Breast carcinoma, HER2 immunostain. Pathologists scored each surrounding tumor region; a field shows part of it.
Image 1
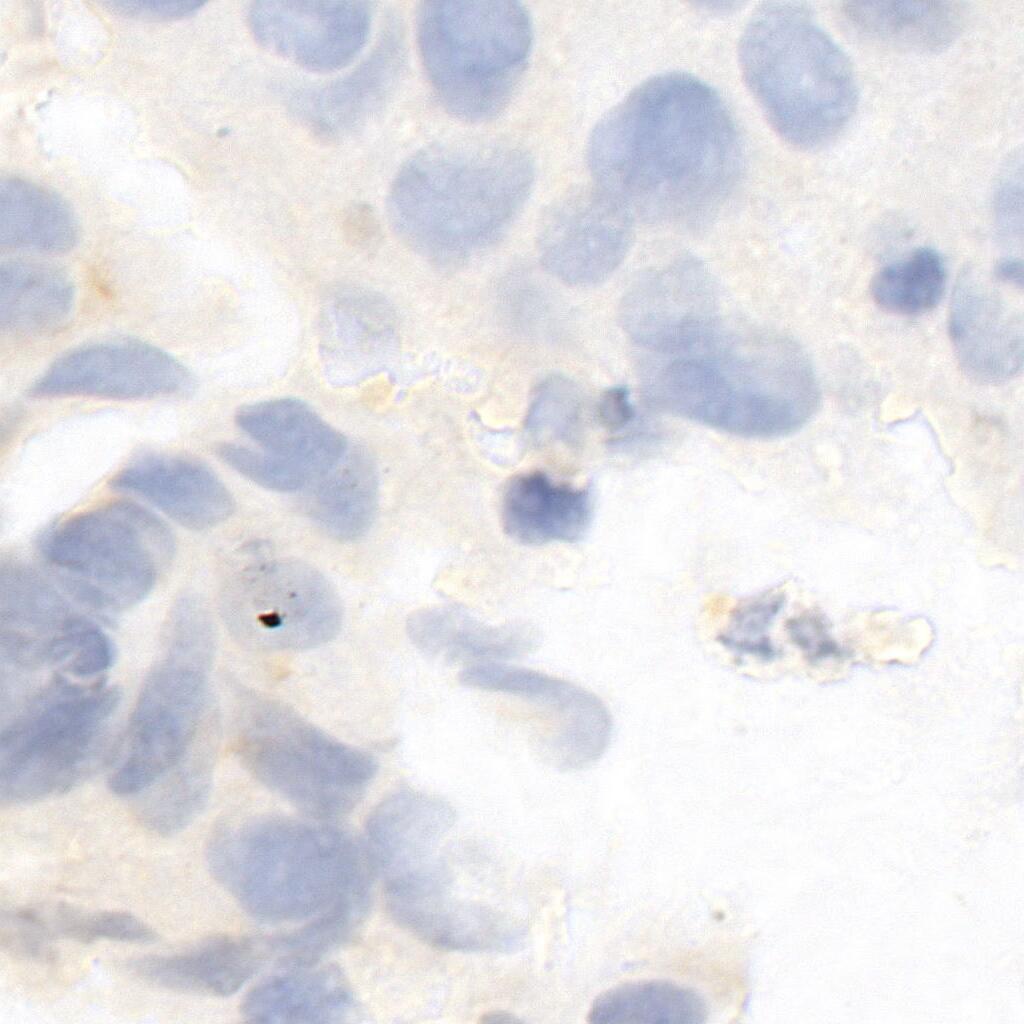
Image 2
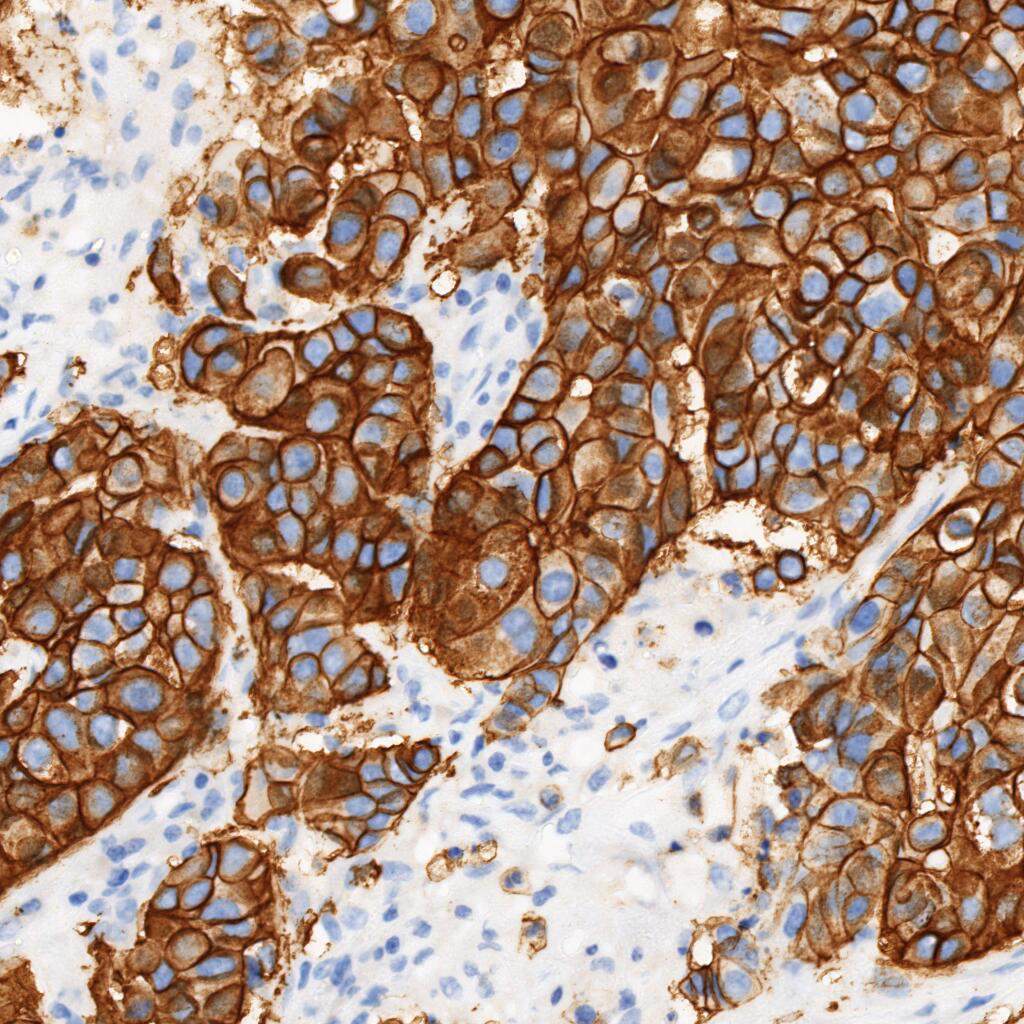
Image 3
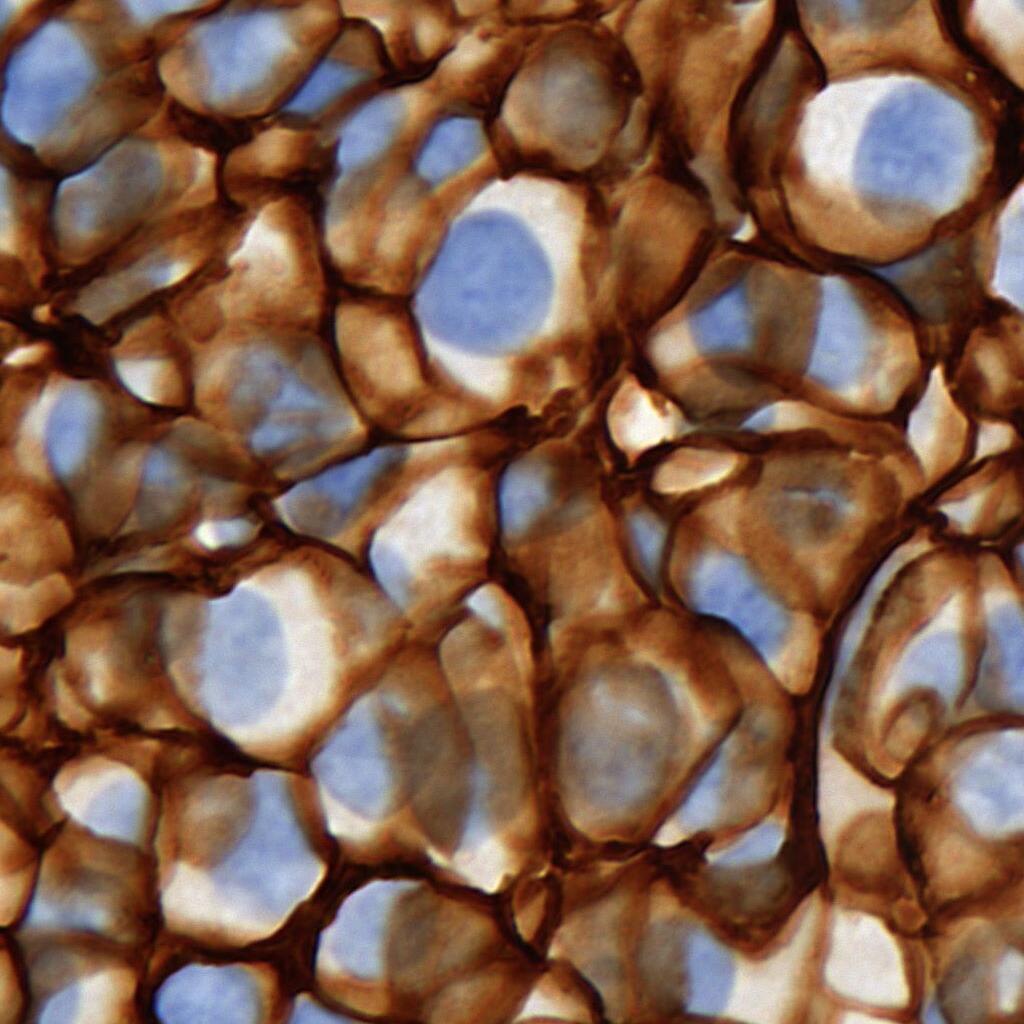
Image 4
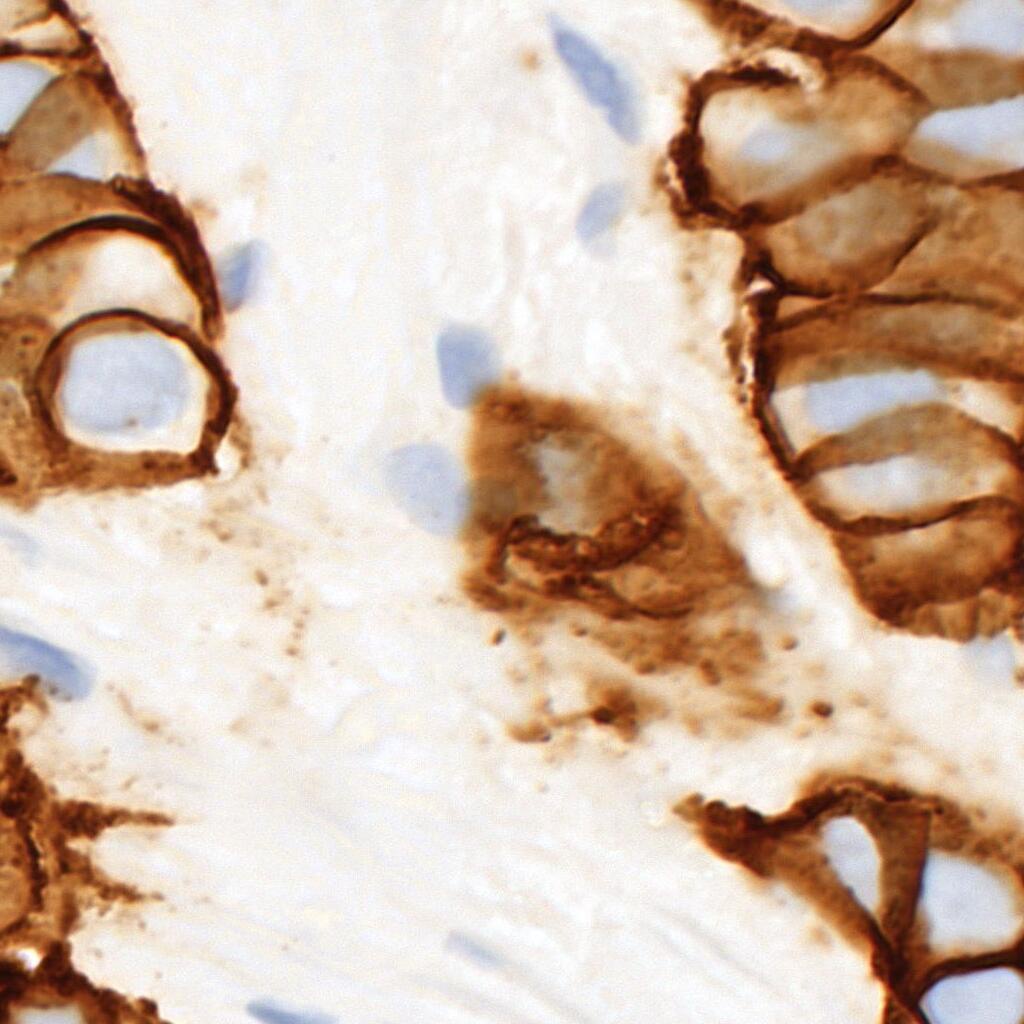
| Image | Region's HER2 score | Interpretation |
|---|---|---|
| 1 | 0 | negative |
| 2 | 3+ | positive |
| 3 | 3+ | positive |
| 4 | 3+ | positive |